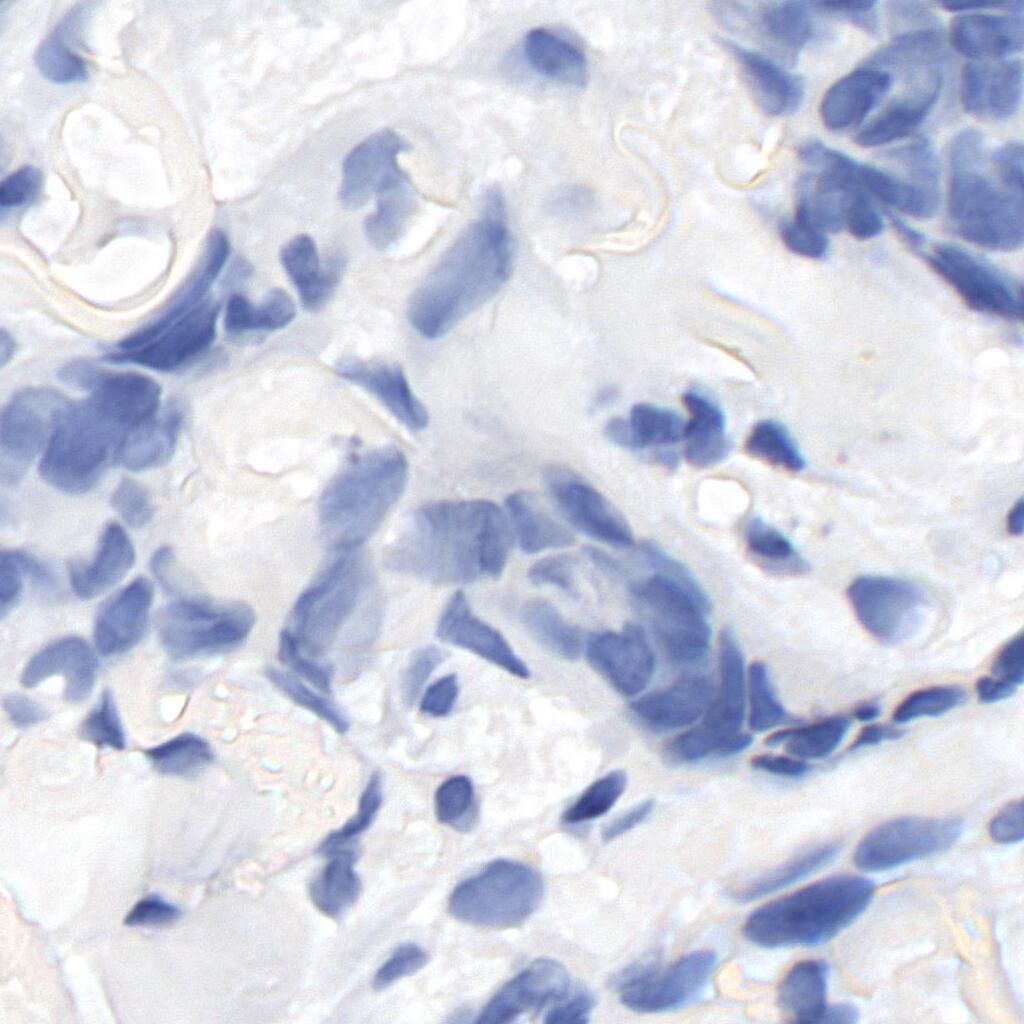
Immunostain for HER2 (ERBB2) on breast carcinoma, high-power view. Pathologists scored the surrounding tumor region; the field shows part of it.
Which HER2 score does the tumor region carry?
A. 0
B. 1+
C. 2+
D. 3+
A. 0